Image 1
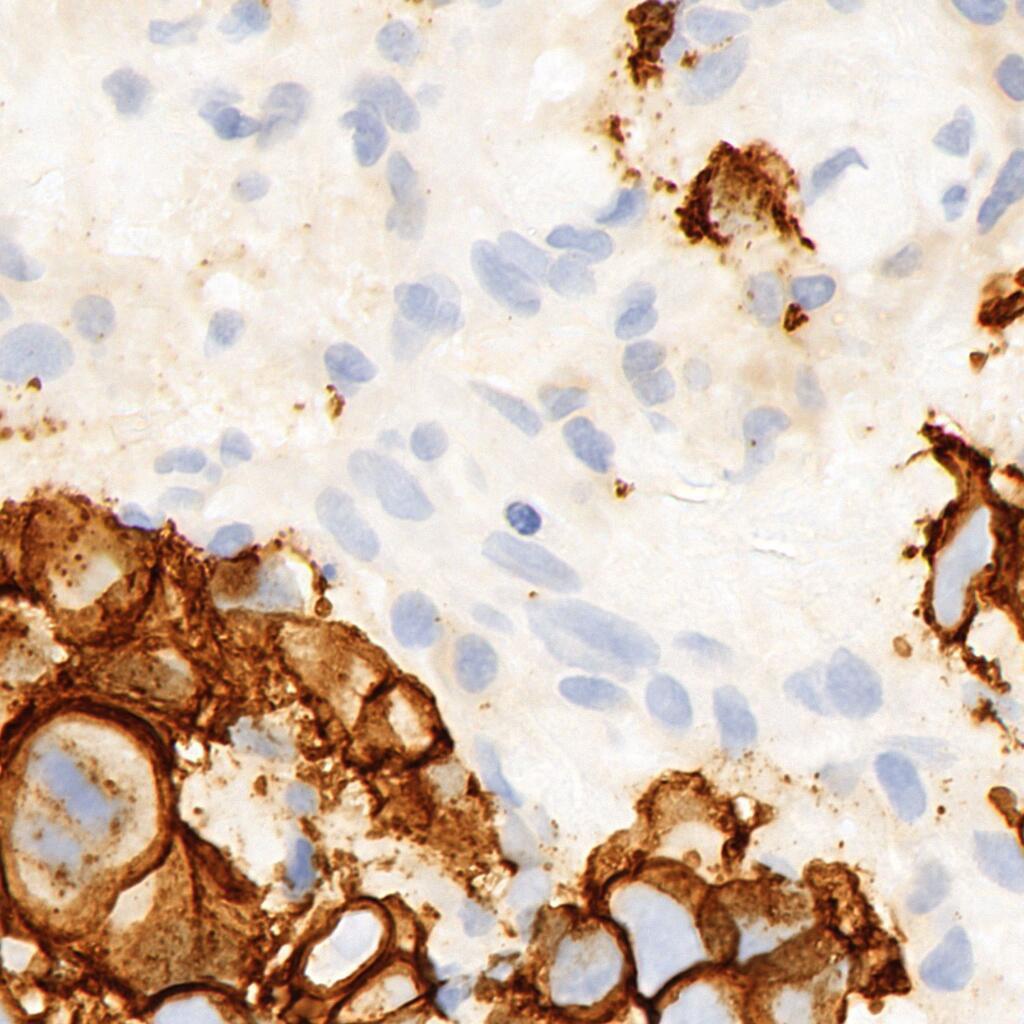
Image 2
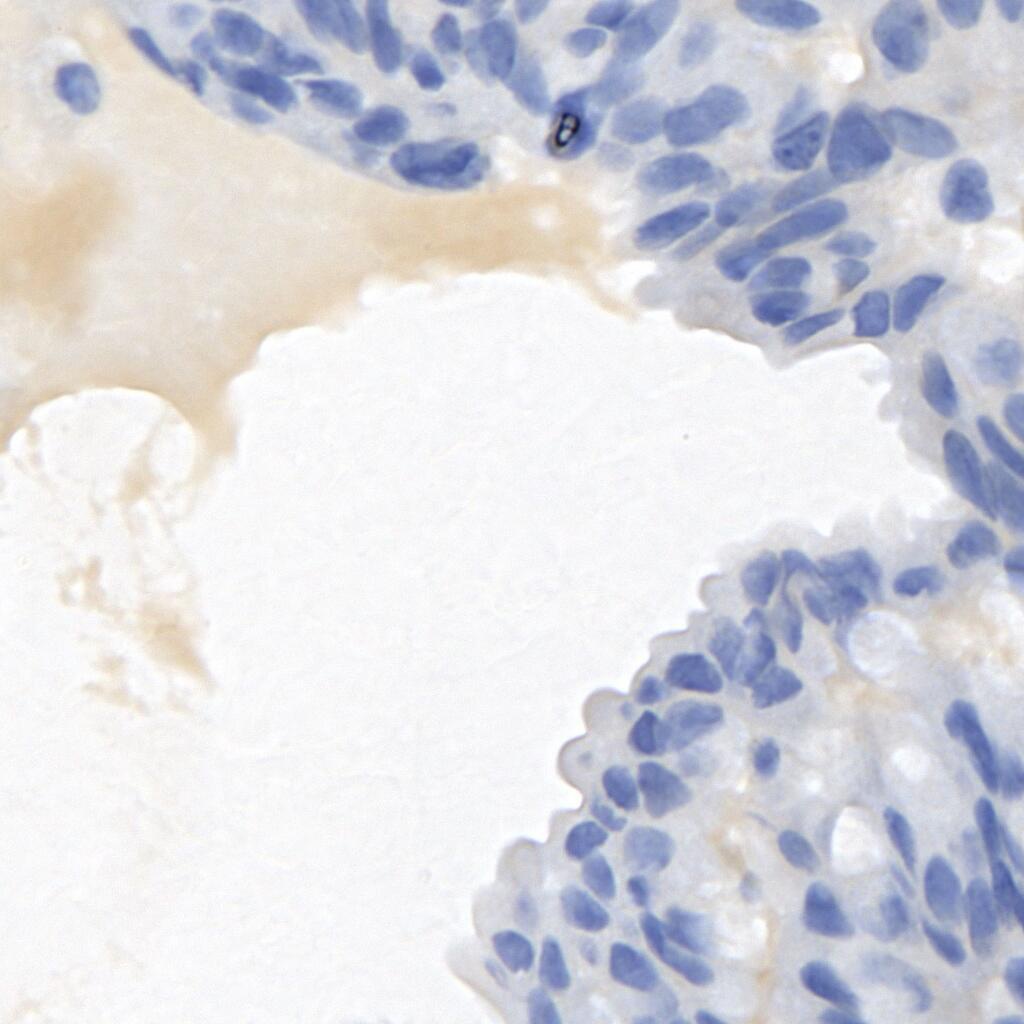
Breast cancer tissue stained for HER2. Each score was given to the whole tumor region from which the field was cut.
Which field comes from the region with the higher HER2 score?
The region of Image 1 (3+) scores higher than the region of Image 2 (0).
Image 1: positive.
Image 2: negative.